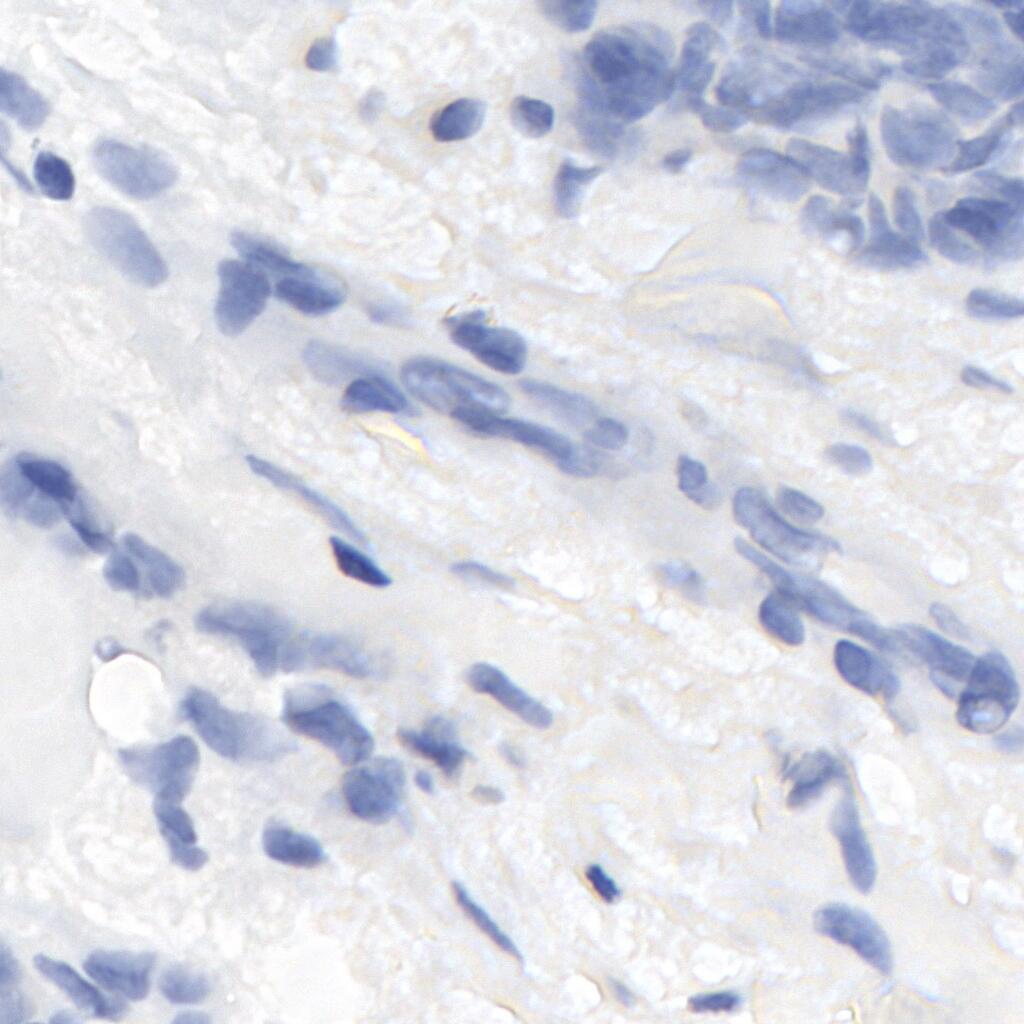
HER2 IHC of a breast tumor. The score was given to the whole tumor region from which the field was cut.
Region's HER2 IHC score: 0 (negative).